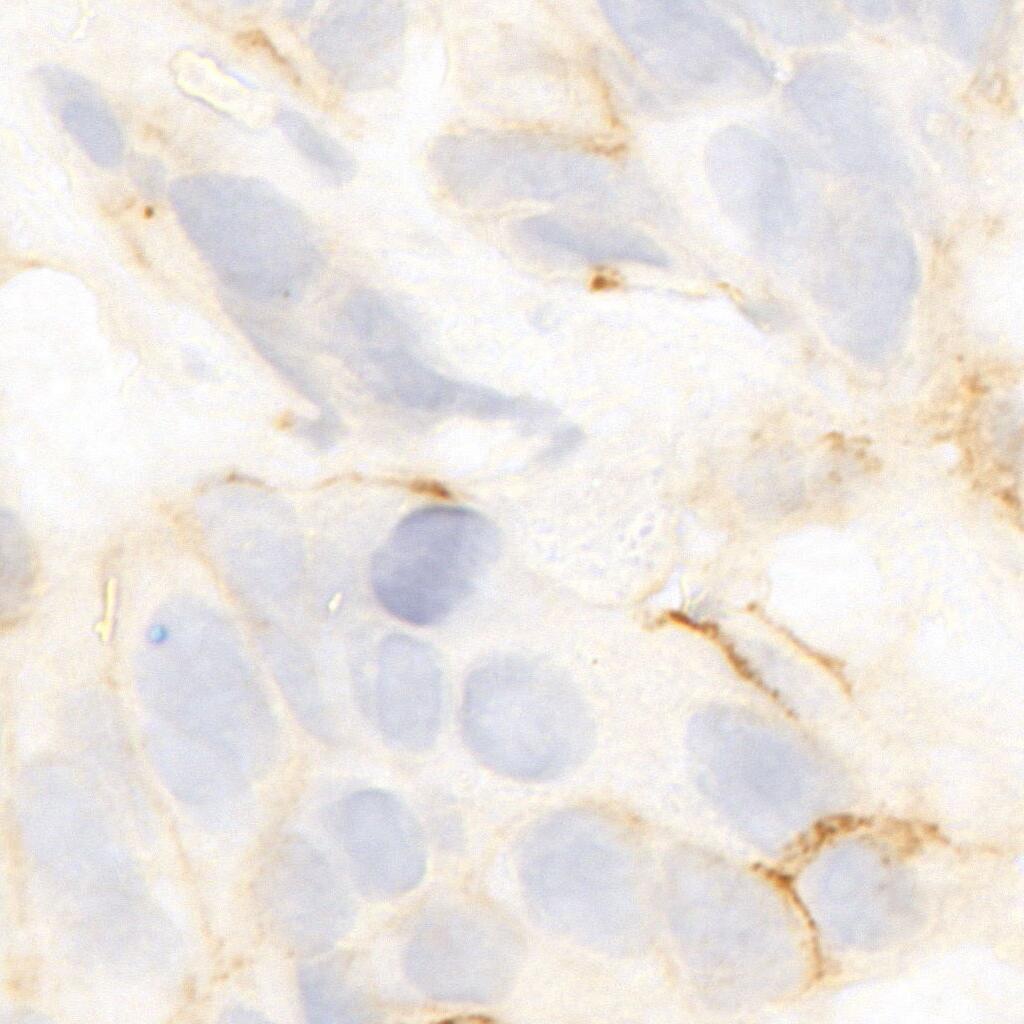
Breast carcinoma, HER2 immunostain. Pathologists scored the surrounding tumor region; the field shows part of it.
The region scores 1+, which is negative. One field does not decide a patient's score, which is read over all tumor cells in the specimen.